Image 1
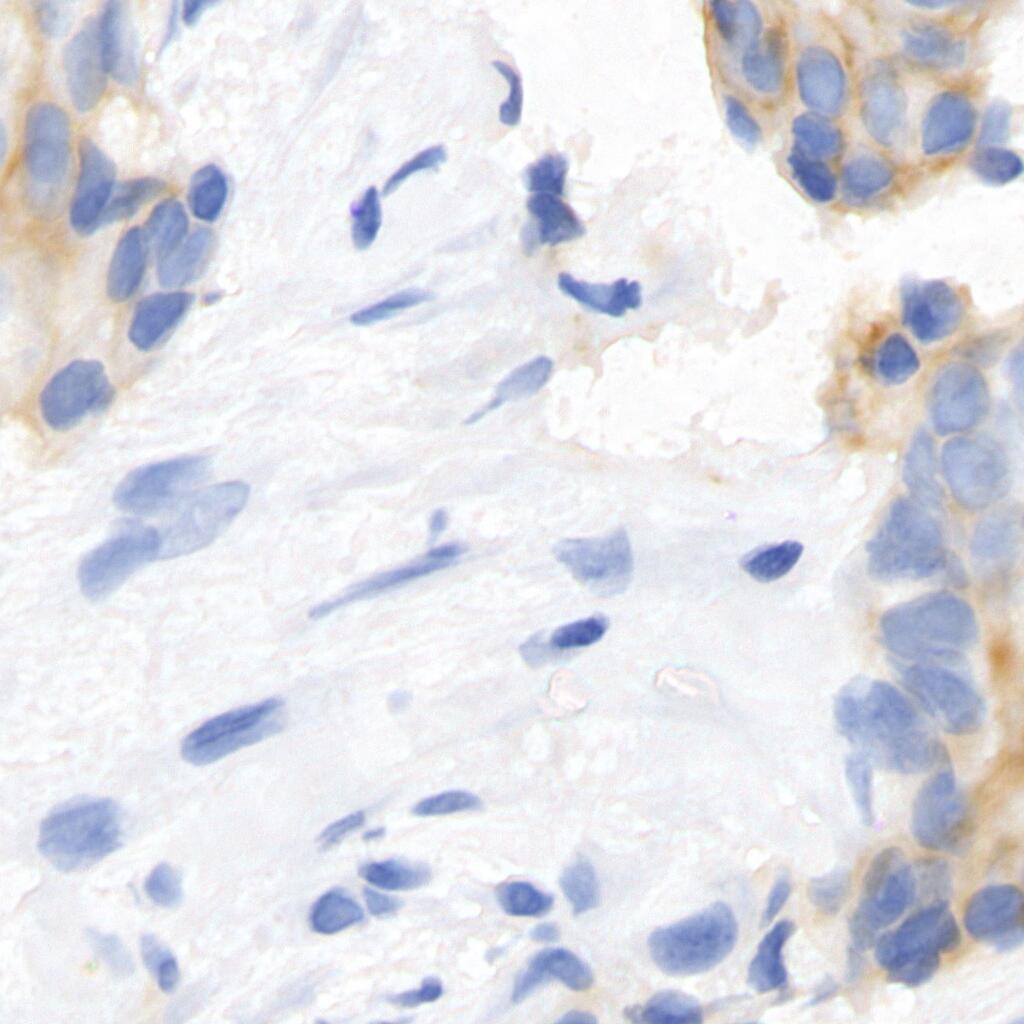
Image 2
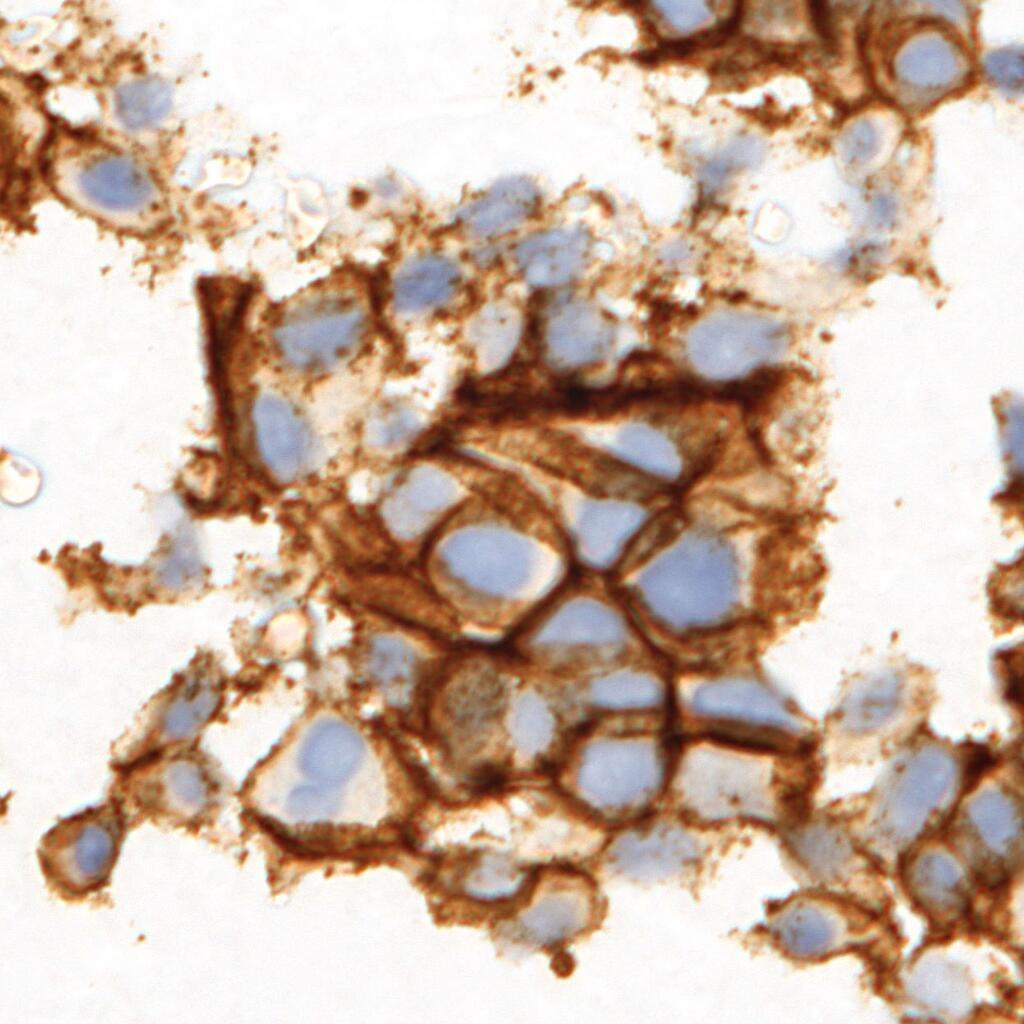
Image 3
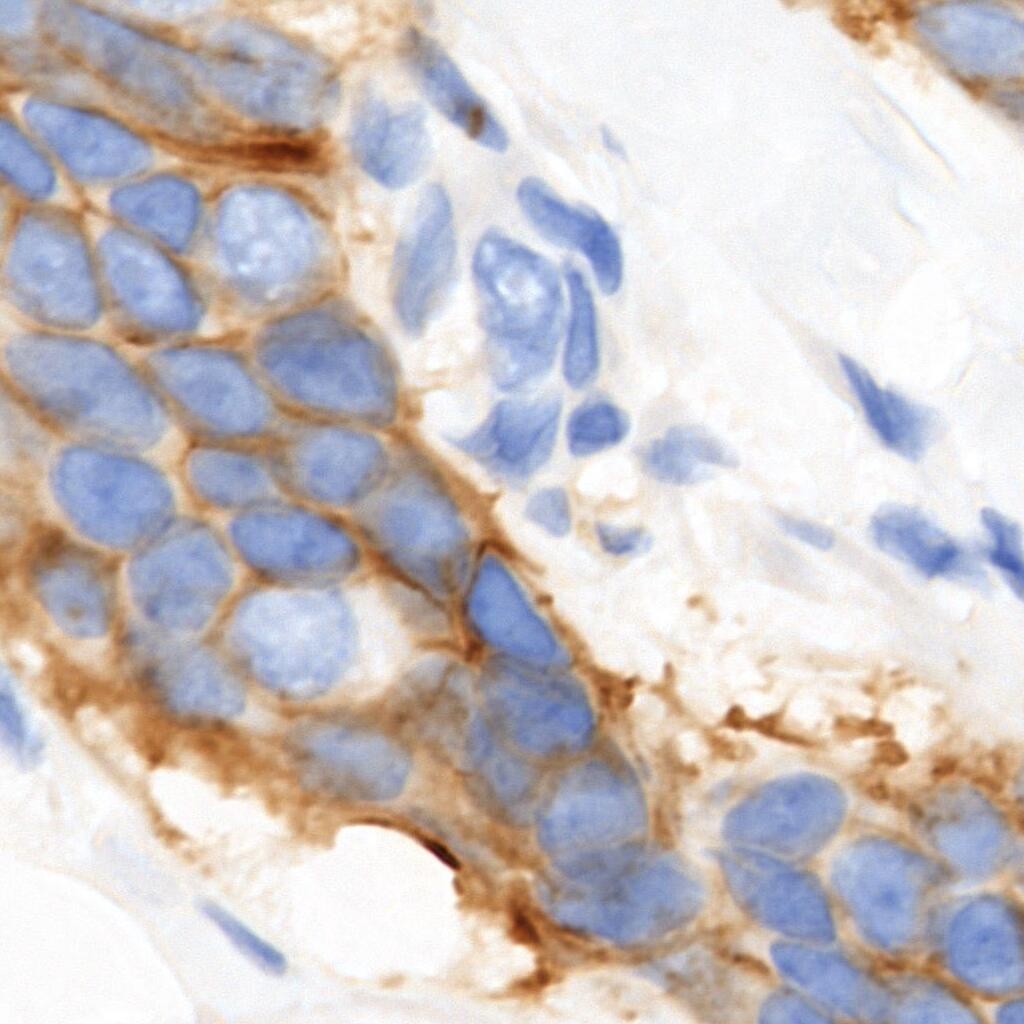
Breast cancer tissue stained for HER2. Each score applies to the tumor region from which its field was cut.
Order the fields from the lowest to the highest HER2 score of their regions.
Image 1 (1+), Image 3 (2+), Image 2 (3+).
Image 1: negative.
Image 2: positive.
Image 3: equivocal.